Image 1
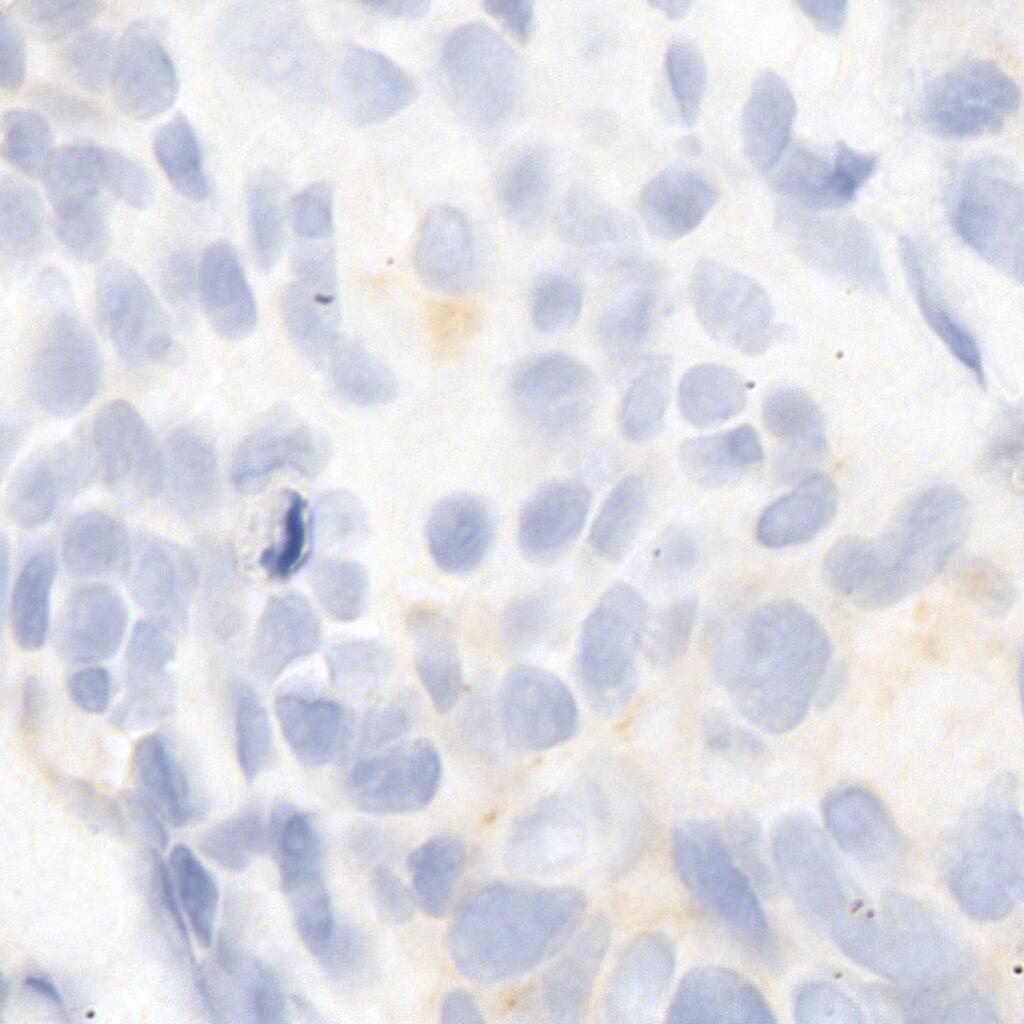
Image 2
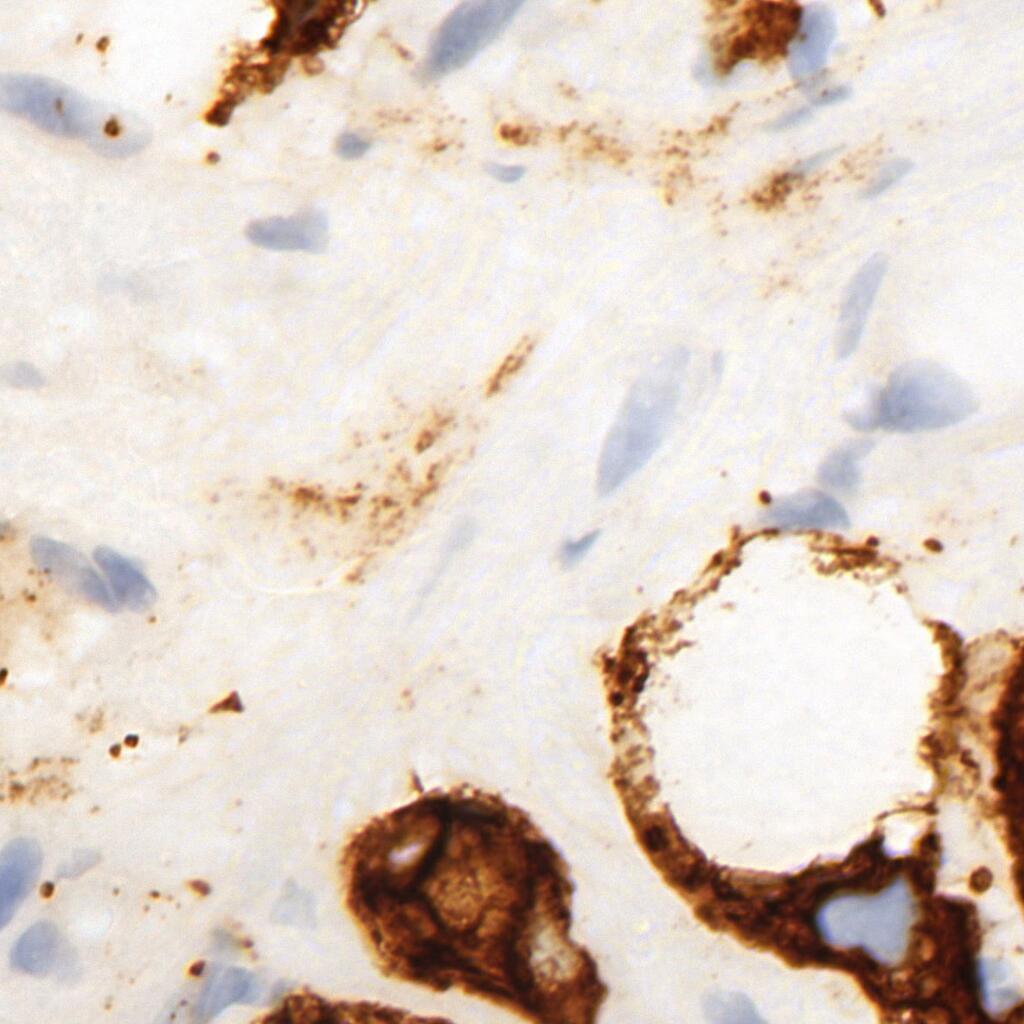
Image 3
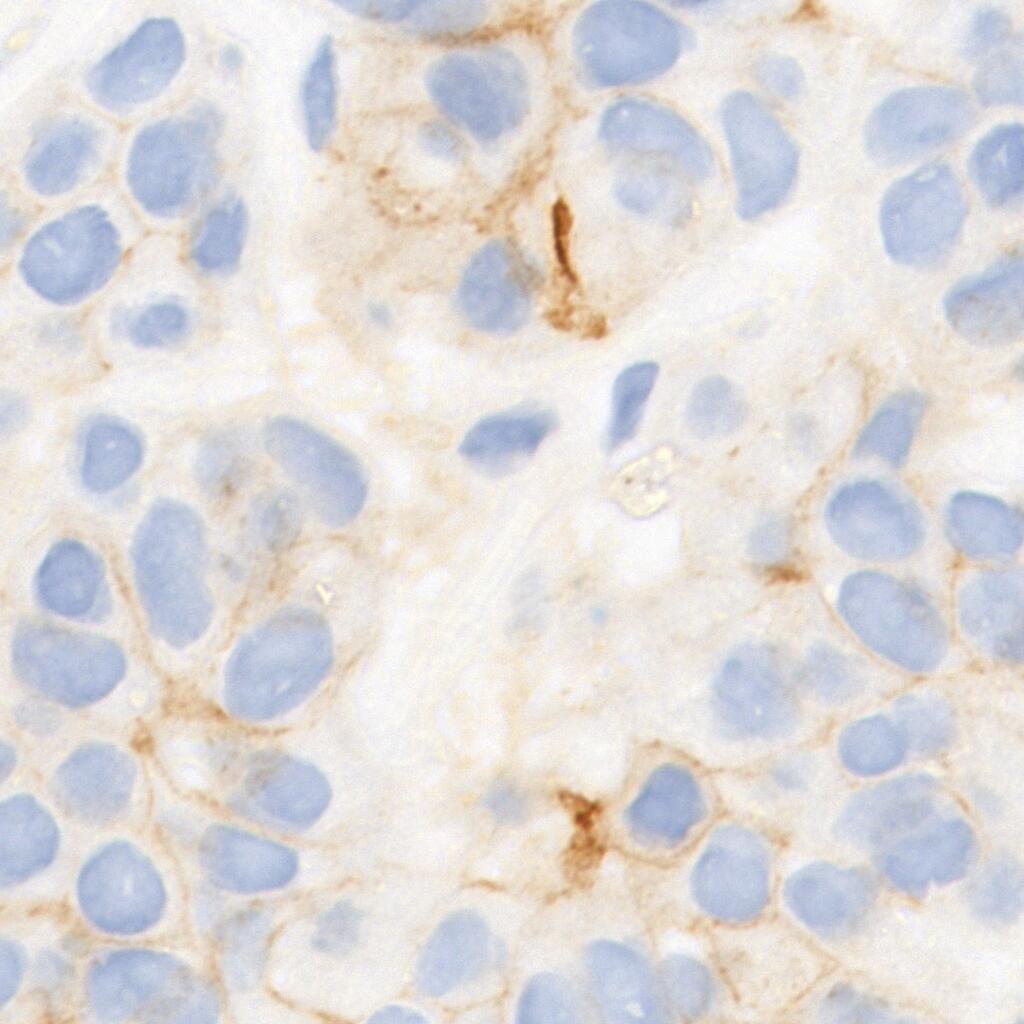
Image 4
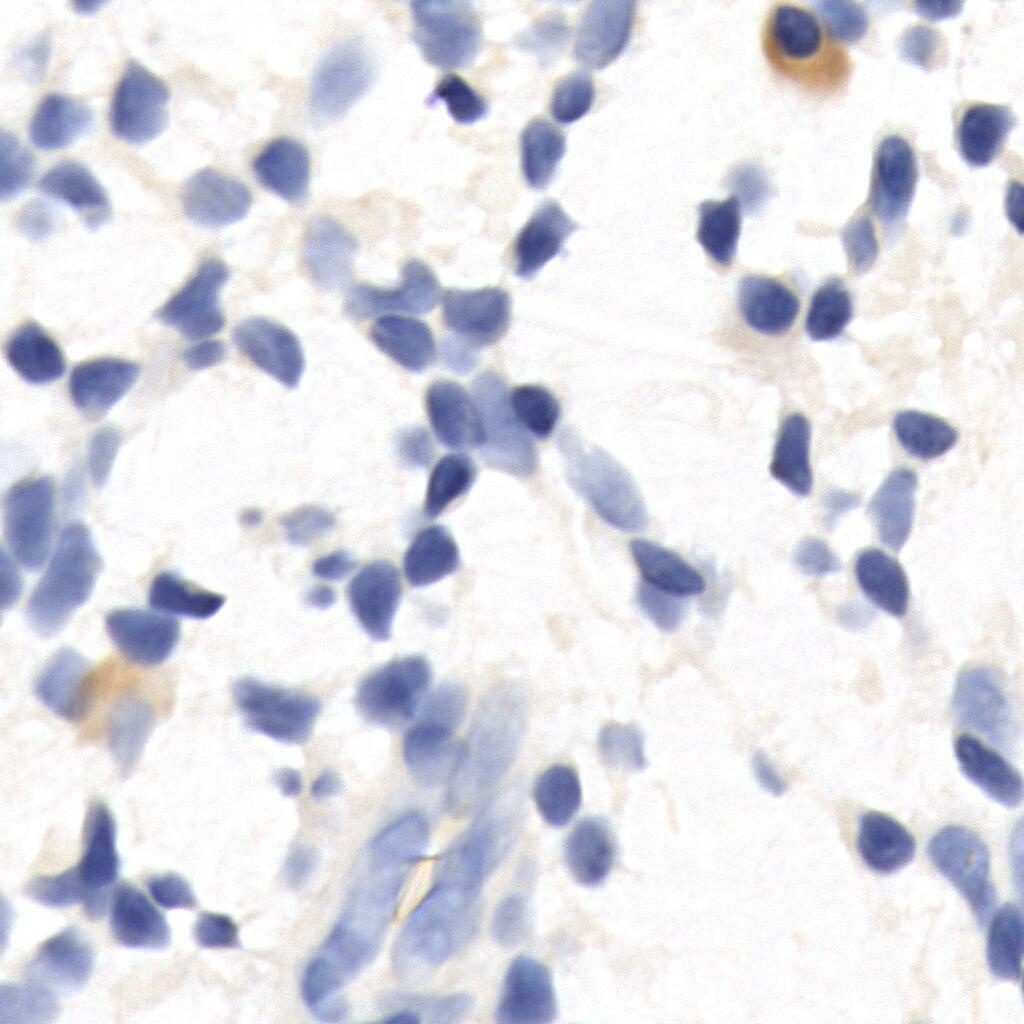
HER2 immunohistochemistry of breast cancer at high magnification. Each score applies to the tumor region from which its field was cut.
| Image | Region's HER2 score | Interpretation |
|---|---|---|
| 1 | 0 | negative |
| 2 | 3+ | positive |
| 3 | 1+ | negative |
| 4 | 0 | negative |